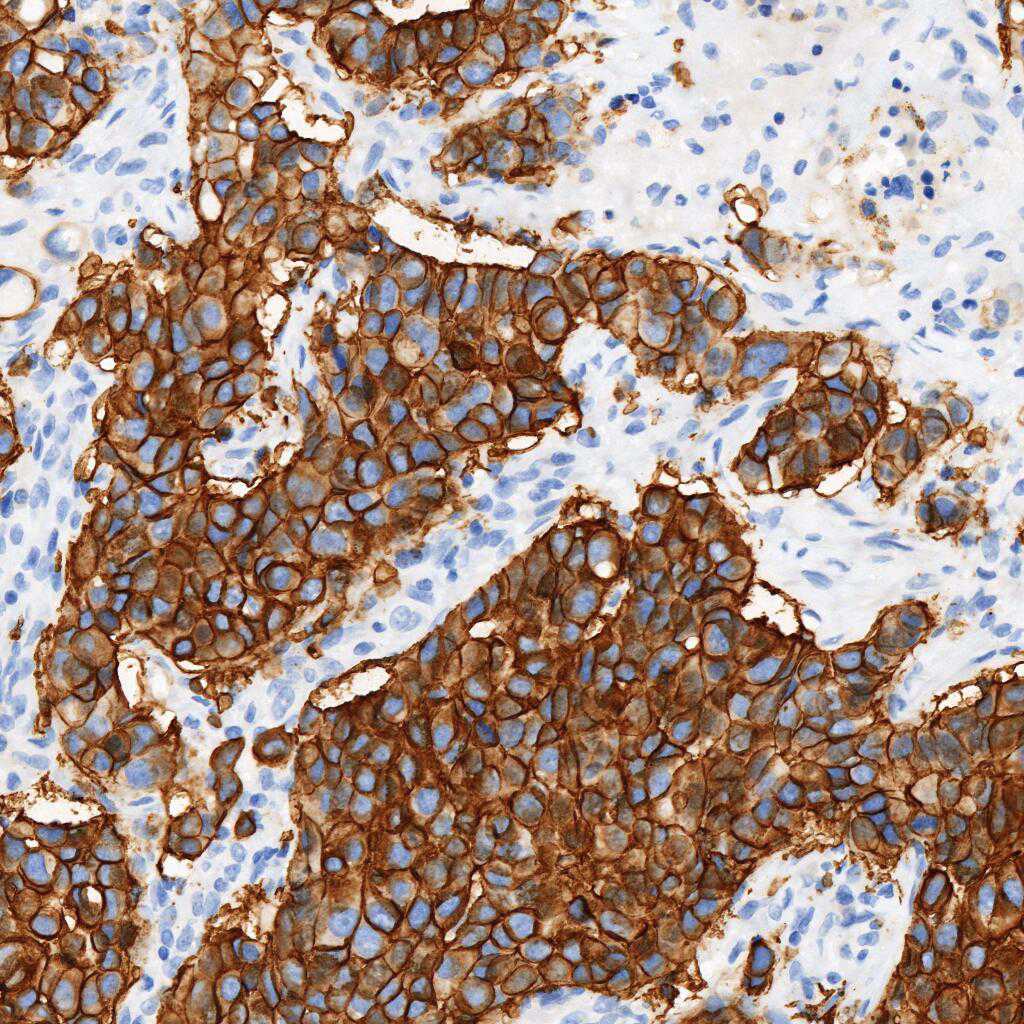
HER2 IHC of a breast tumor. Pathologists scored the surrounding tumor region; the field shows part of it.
Region's HER2 IHC score: 3+, positive.